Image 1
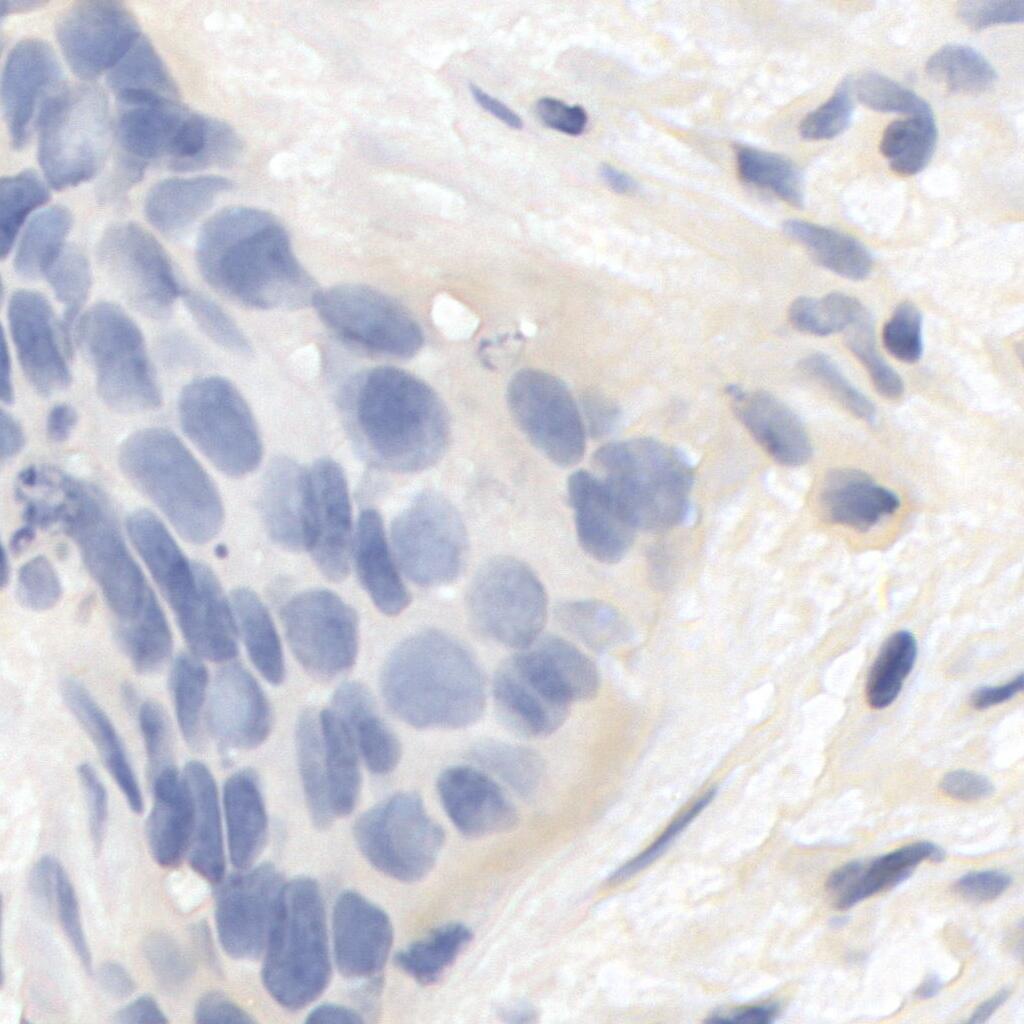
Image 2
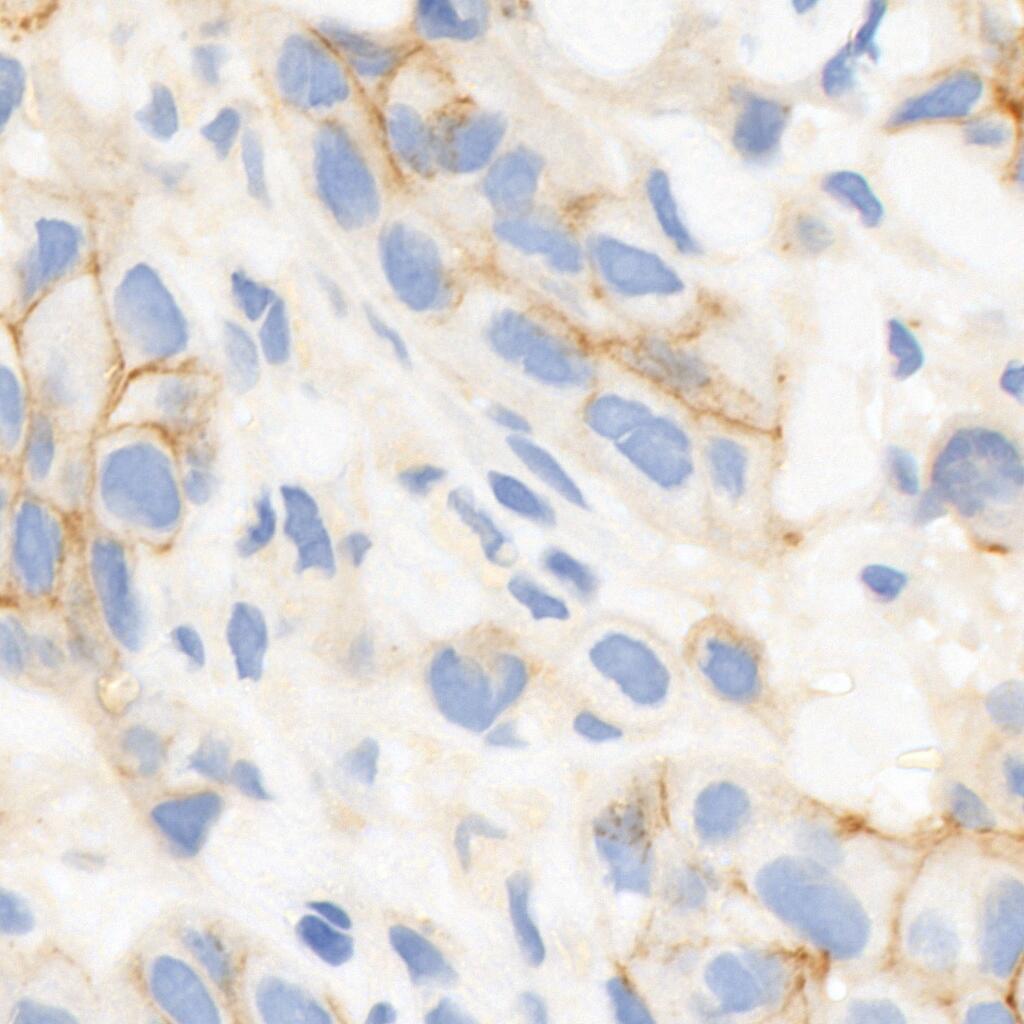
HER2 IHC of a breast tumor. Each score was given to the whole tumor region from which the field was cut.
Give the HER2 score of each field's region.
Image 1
HER2 score of the region: 0 (negative).
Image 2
The region is negative for HER2 by immunohistochemistry (score 1+).